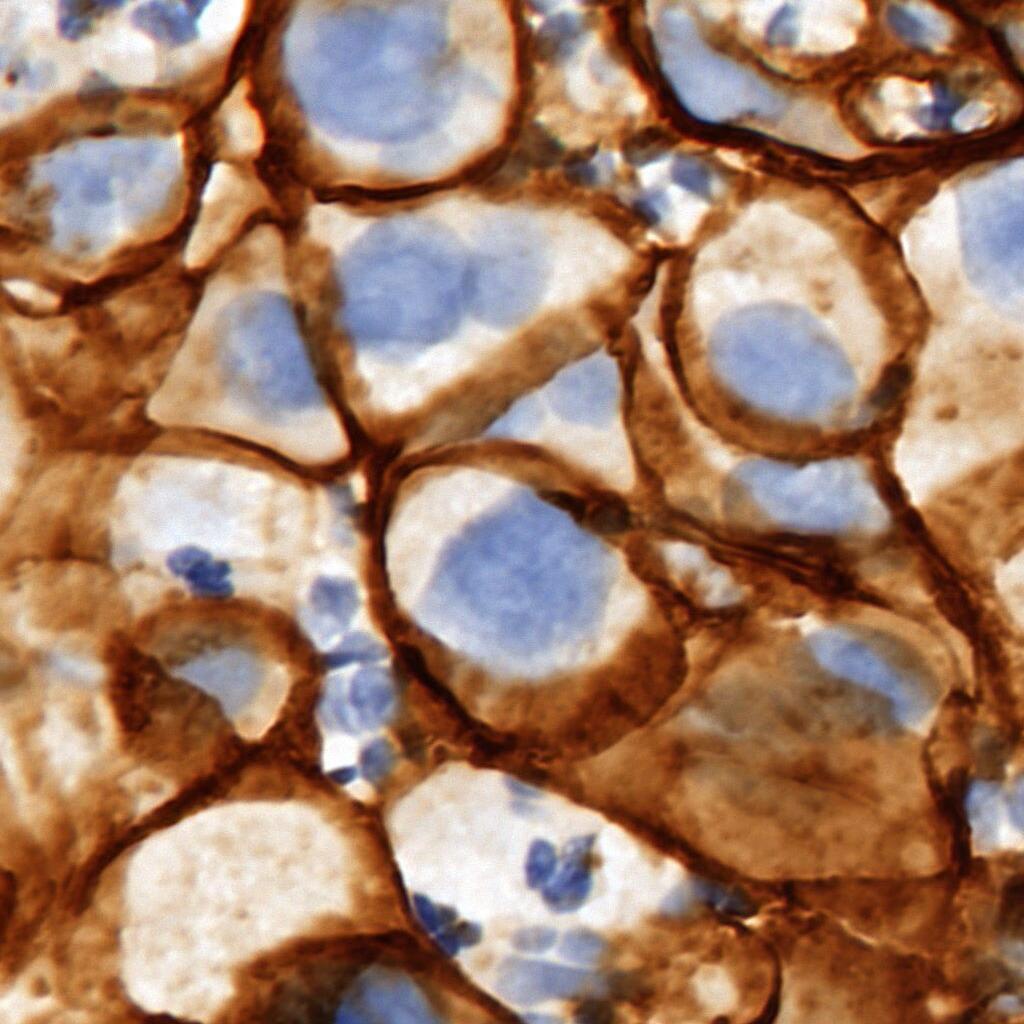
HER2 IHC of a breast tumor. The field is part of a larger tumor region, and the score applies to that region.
{"region_her2_ihc_score": "3+", "interpretation": "positive"}